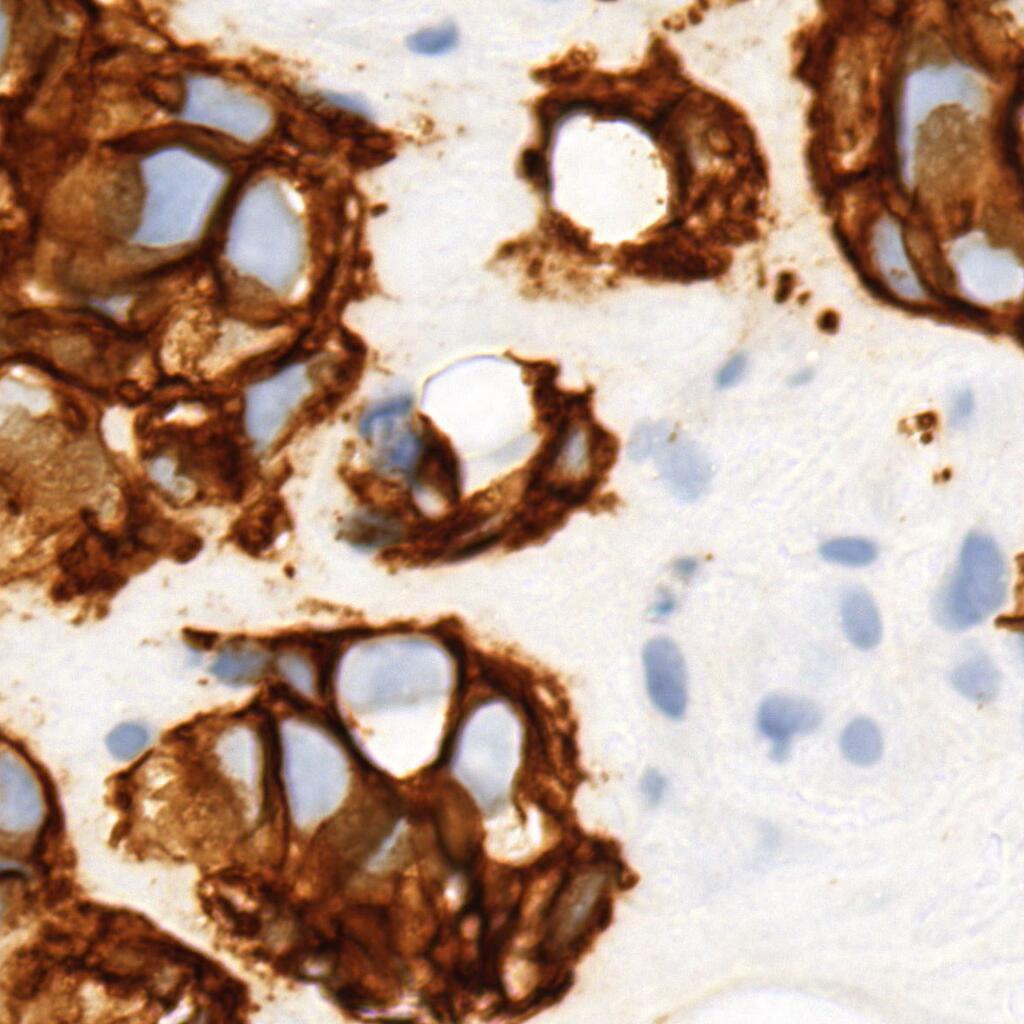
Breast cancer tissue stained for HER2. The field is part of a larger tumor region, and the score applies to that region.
{"region_her2_score": "3+", "interpretation": "positive"}